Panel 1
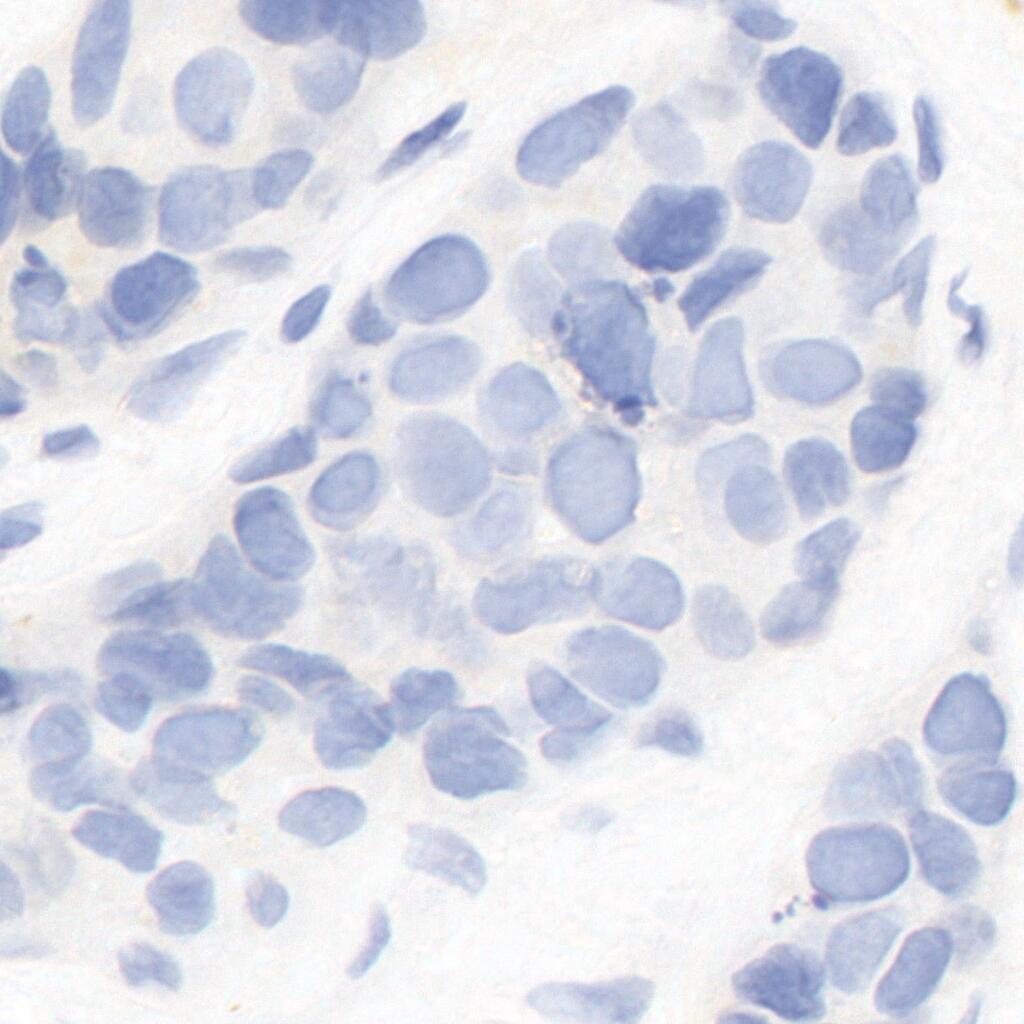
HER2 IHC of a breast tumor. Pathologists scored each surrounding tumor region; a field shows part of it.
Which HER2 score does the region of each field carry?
The region is negative for HER2 by immunohistochemistry (score 0).
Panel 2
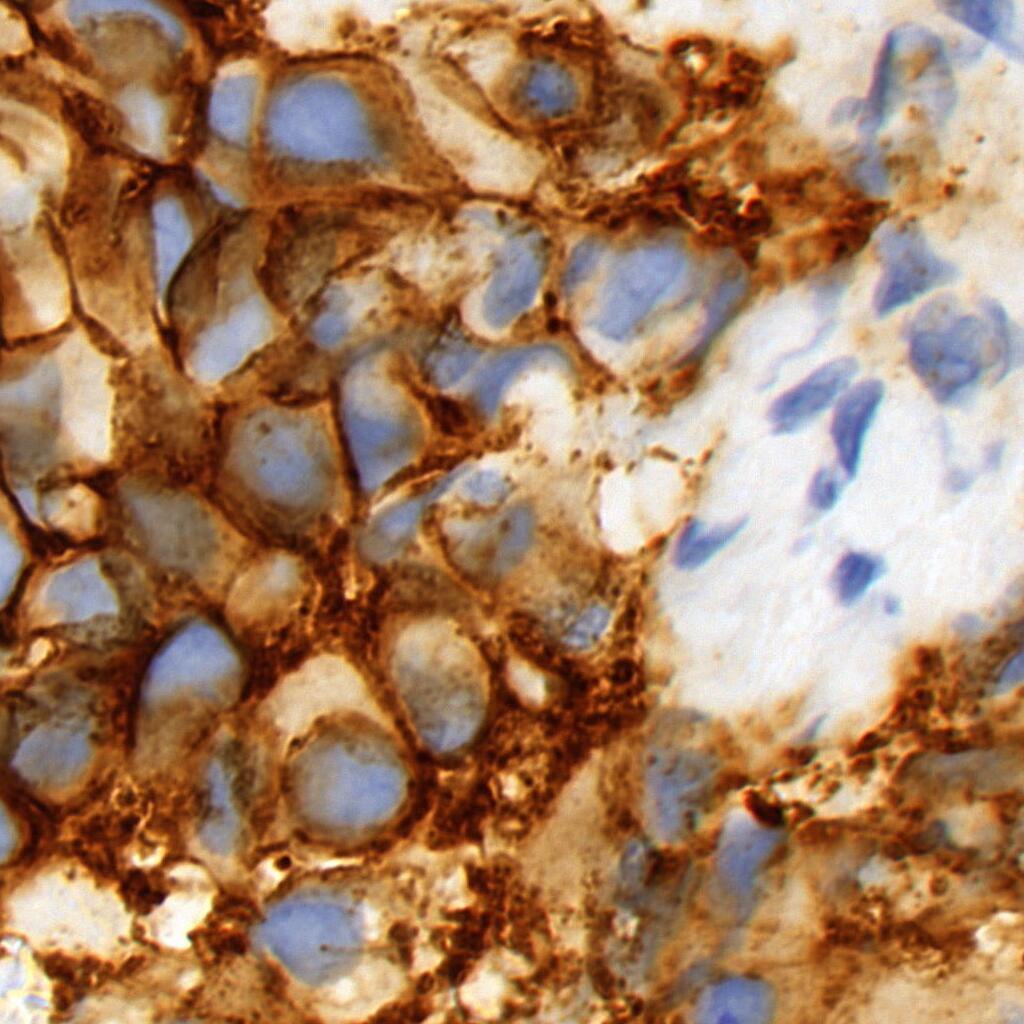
The region scores 3+, a score defined as intense, complete circumferential membrane staining in over 10% of tumor cells. The result is positive.